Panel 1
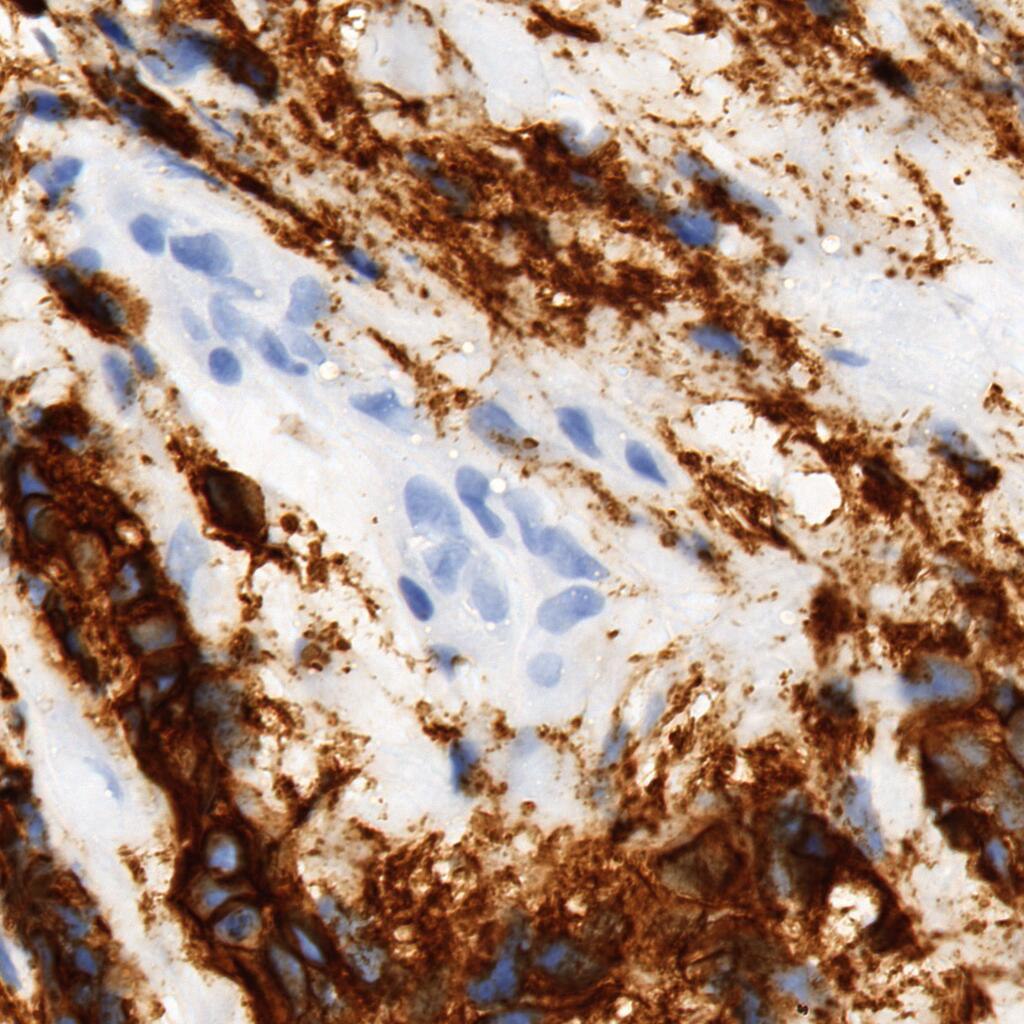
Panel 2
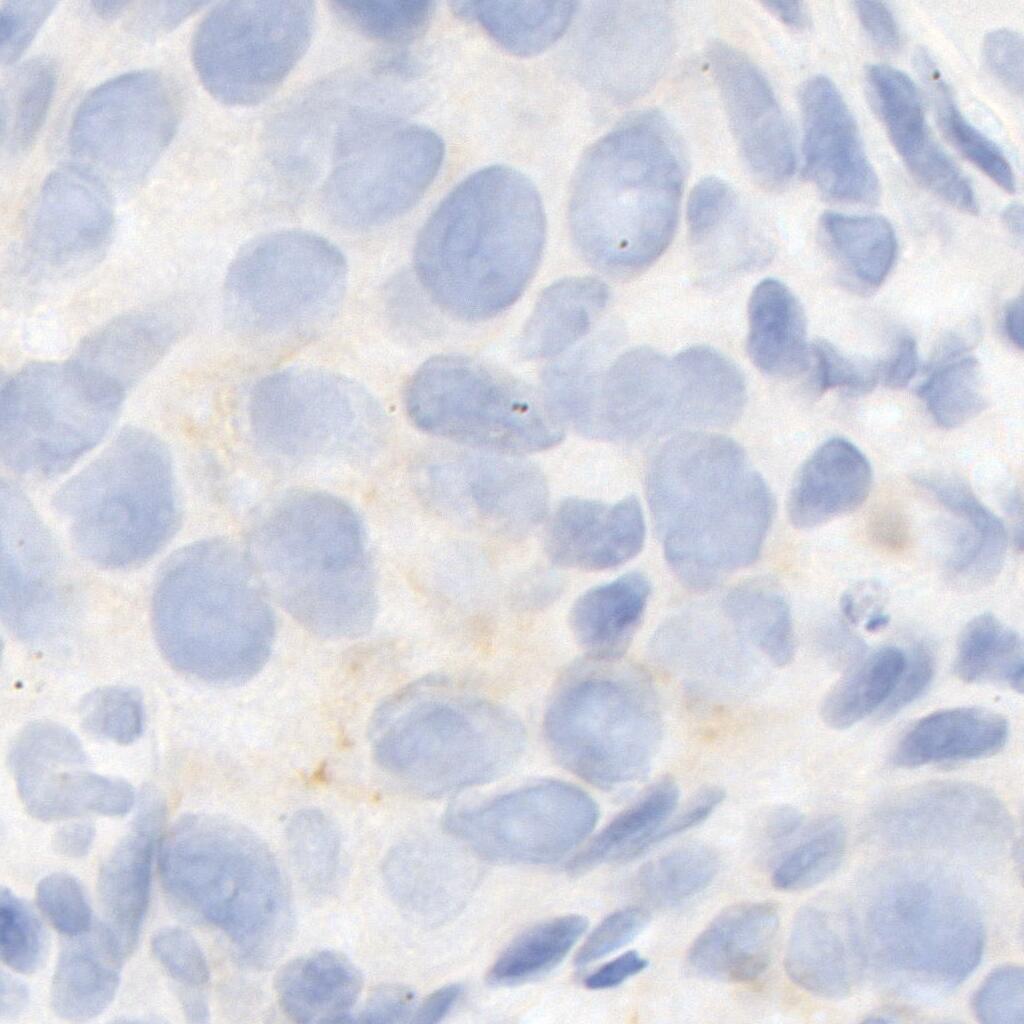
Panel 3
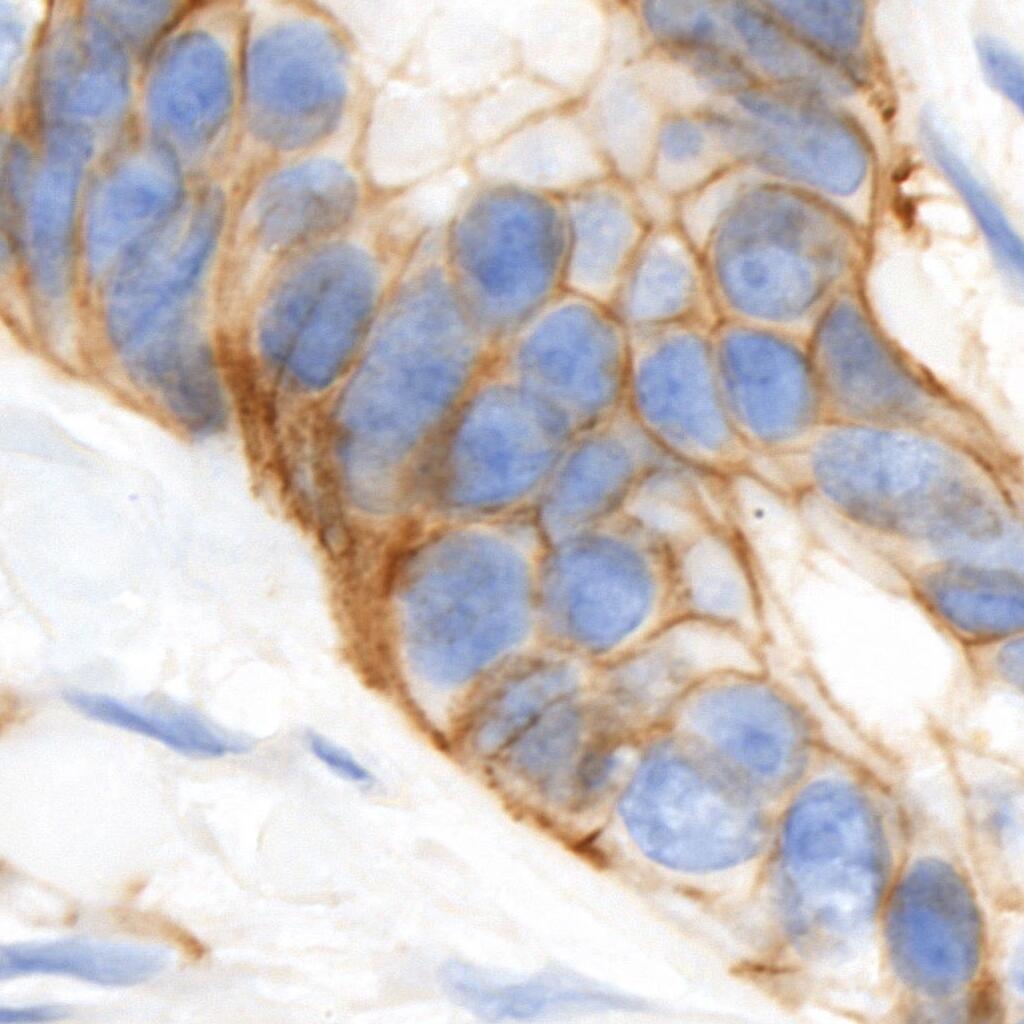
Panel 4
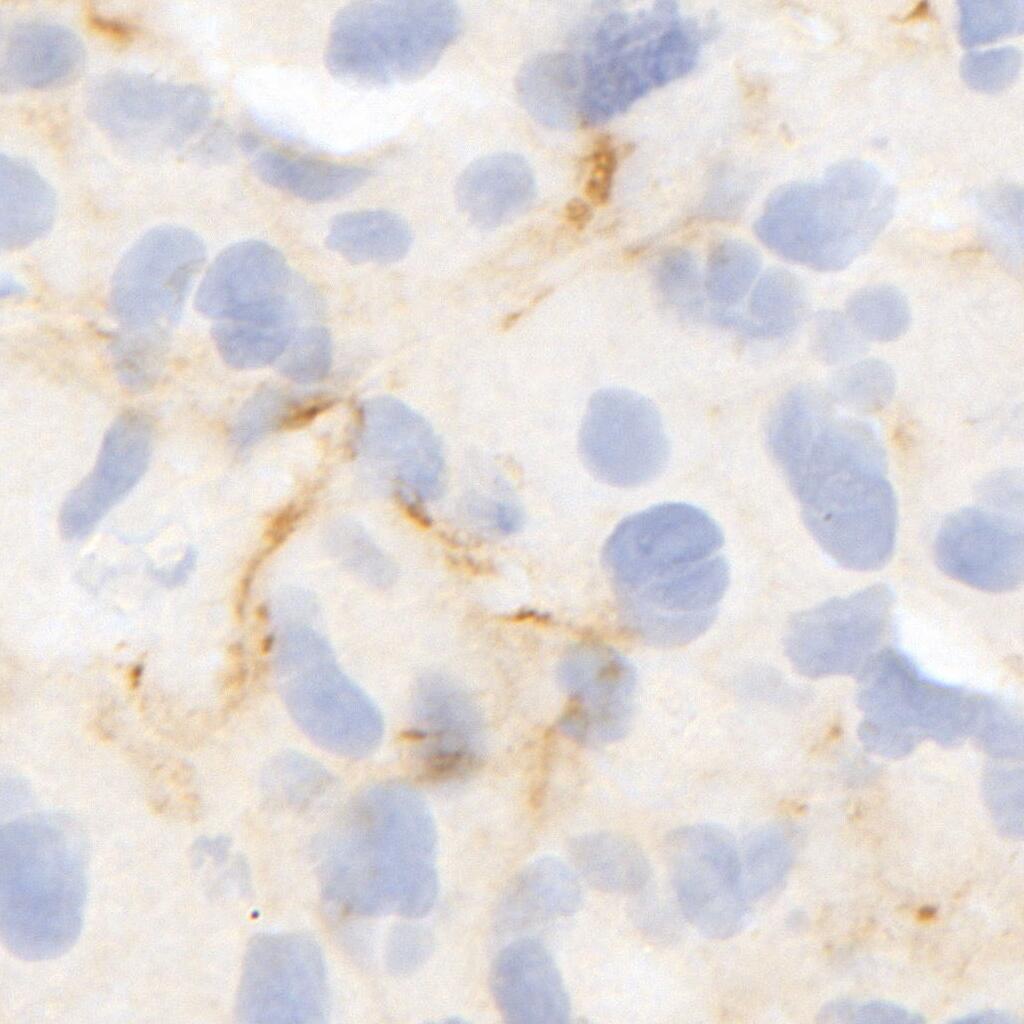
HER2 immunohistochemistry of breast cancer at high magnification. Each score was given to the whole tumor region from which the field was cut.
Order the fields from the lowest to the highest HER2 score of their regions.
Panel 2 (0), Panel 4 (1+), Panel 3 (2+), Panel 1 (3+).
Panel 1: positive.
Panel 2: negative.
Panel 3: equivocal.
Panel 4: negative.